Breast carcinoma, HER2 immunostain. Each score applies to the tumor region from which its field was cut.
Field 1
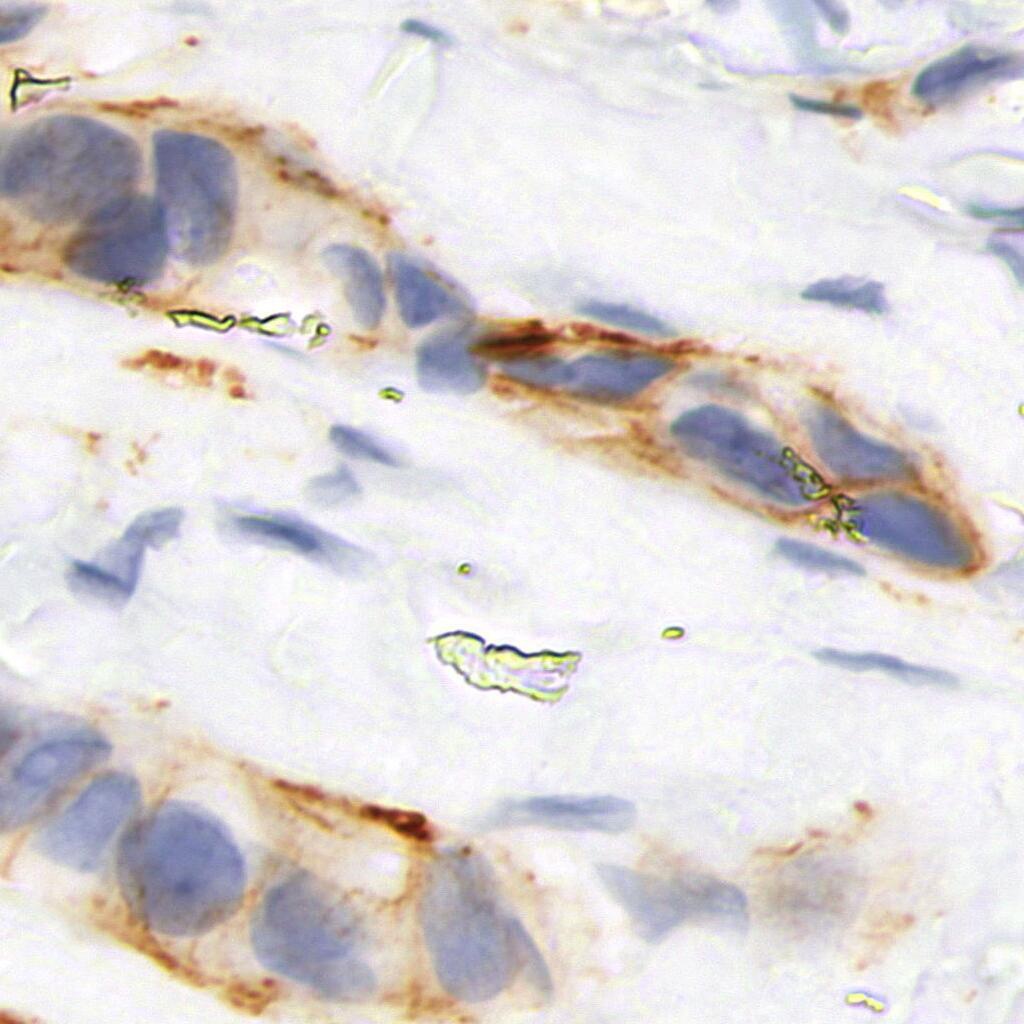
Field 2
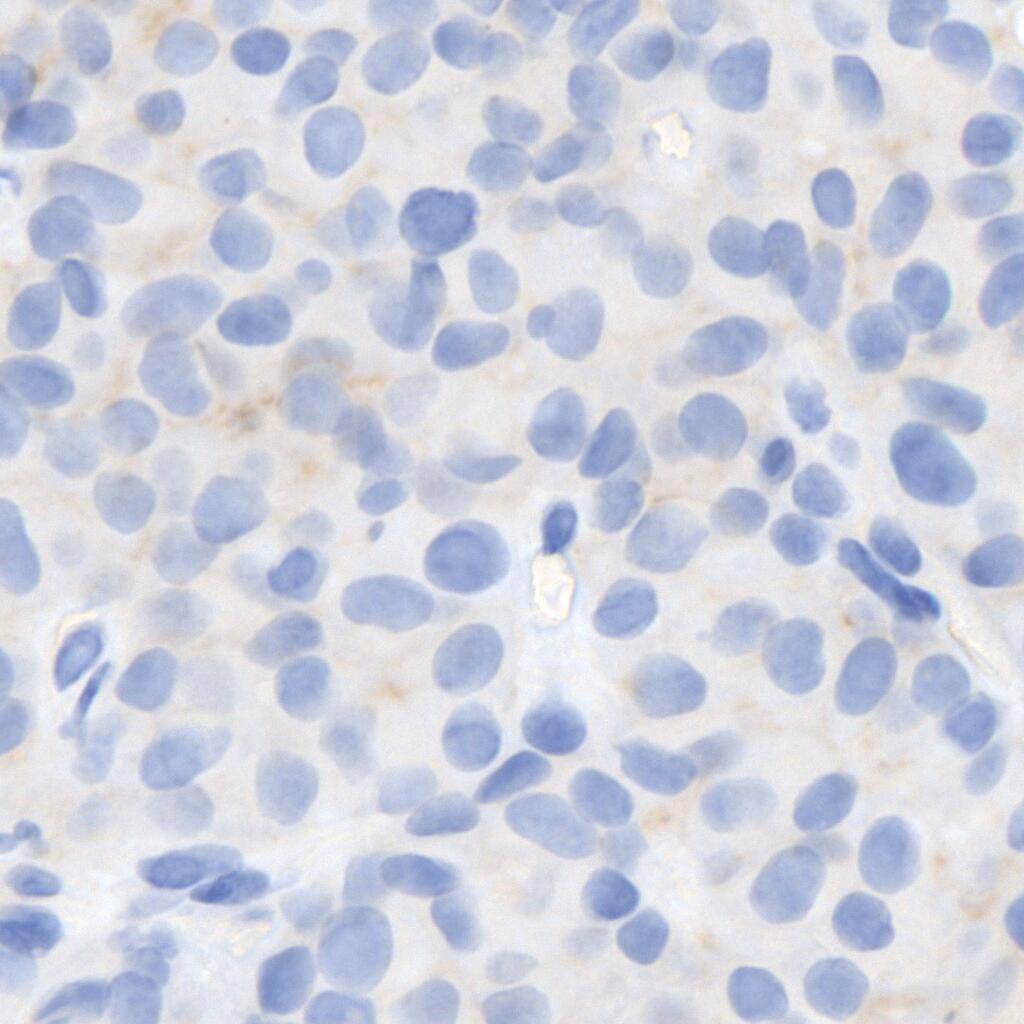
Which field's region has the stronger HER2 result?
The region of Field 1 (1+) scores higher than the region of Field 2 (0).
Field 1: negative.
Field 2: negative.